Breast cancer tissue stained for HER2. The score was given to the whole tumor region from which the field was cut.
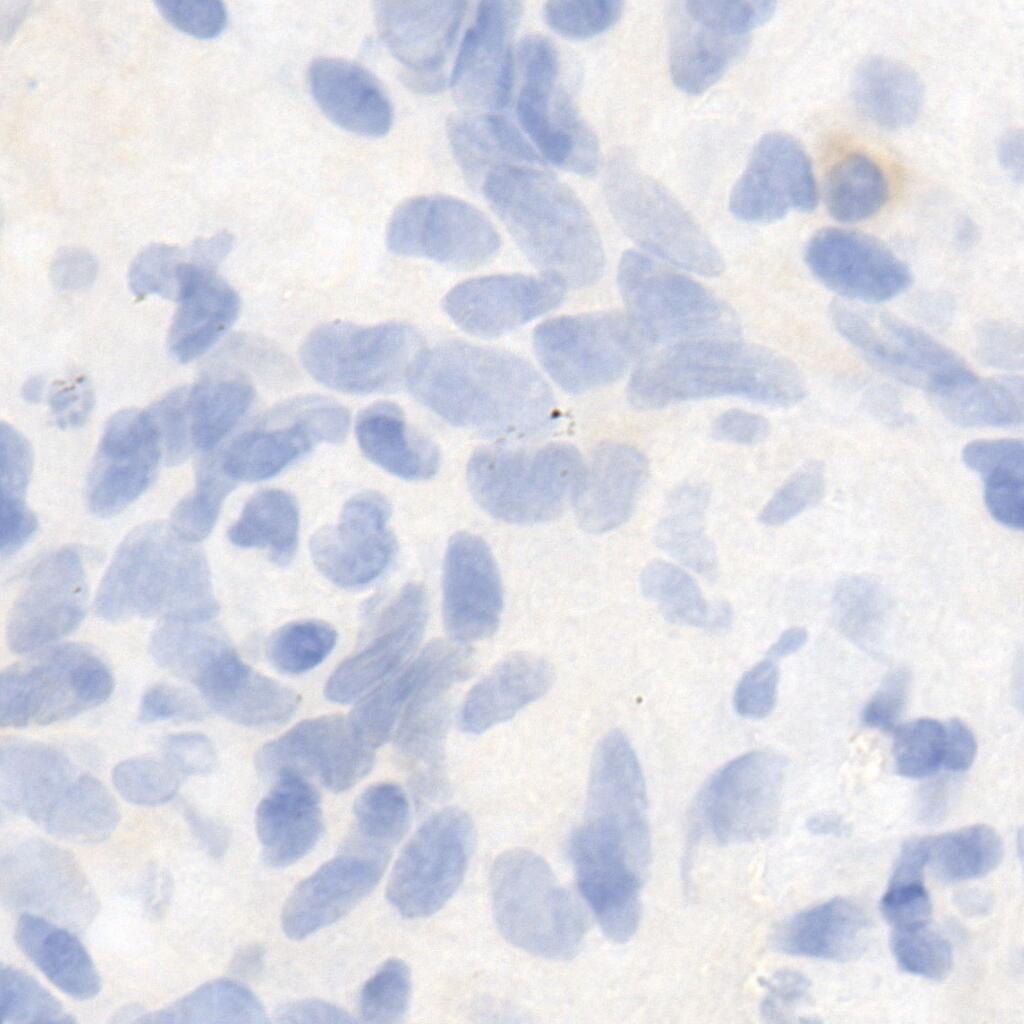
Region's HER2 IHC score: 0
Interpretation: negative